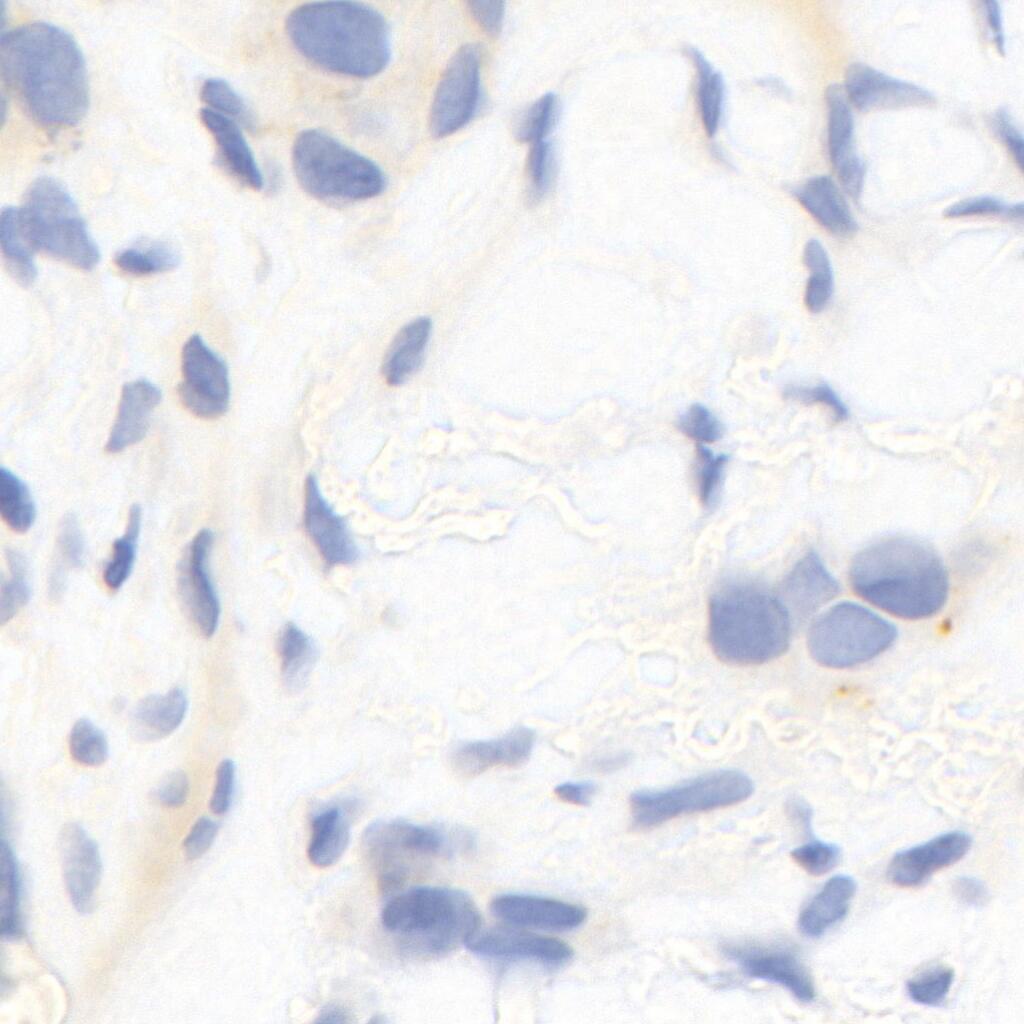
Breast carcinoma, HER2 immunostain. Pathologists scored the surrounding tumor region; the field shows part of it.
{"region_her2_ihc_score": "0", "interpretation": "negative"}